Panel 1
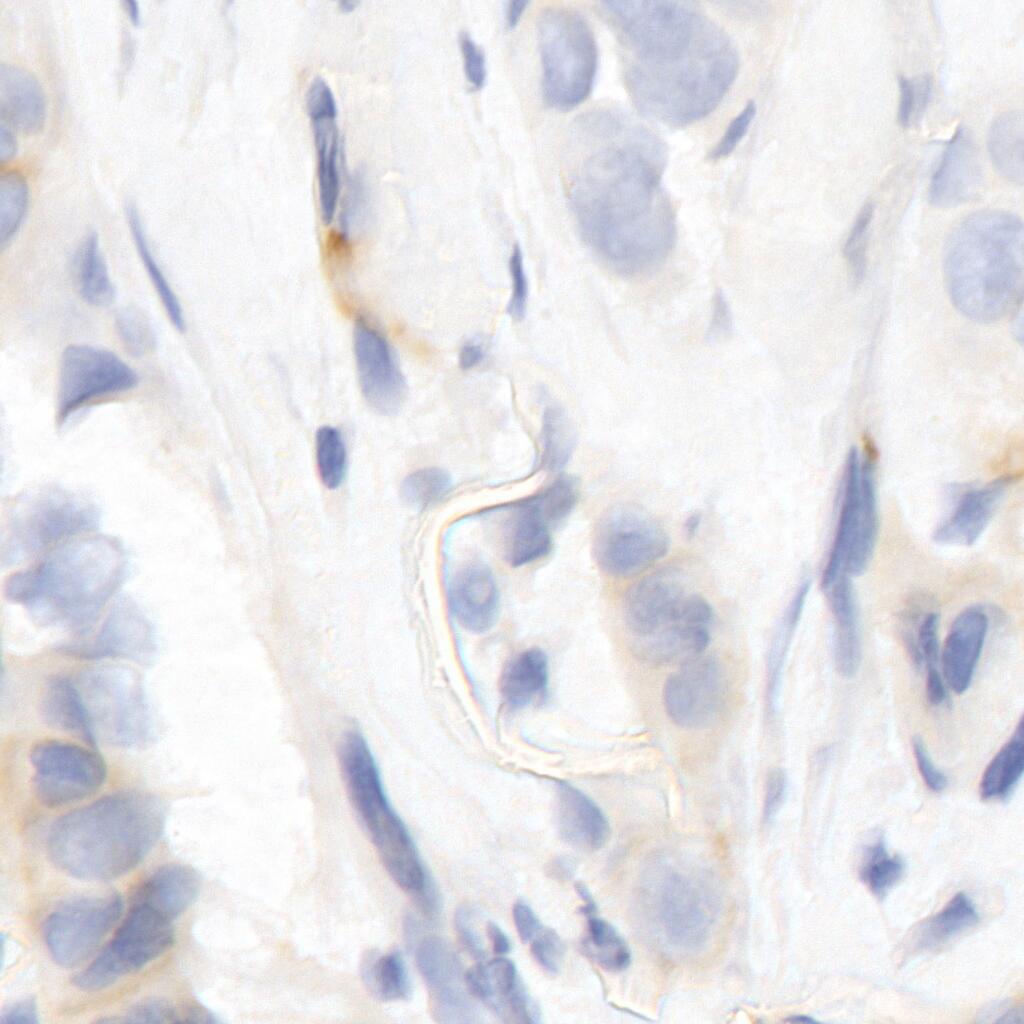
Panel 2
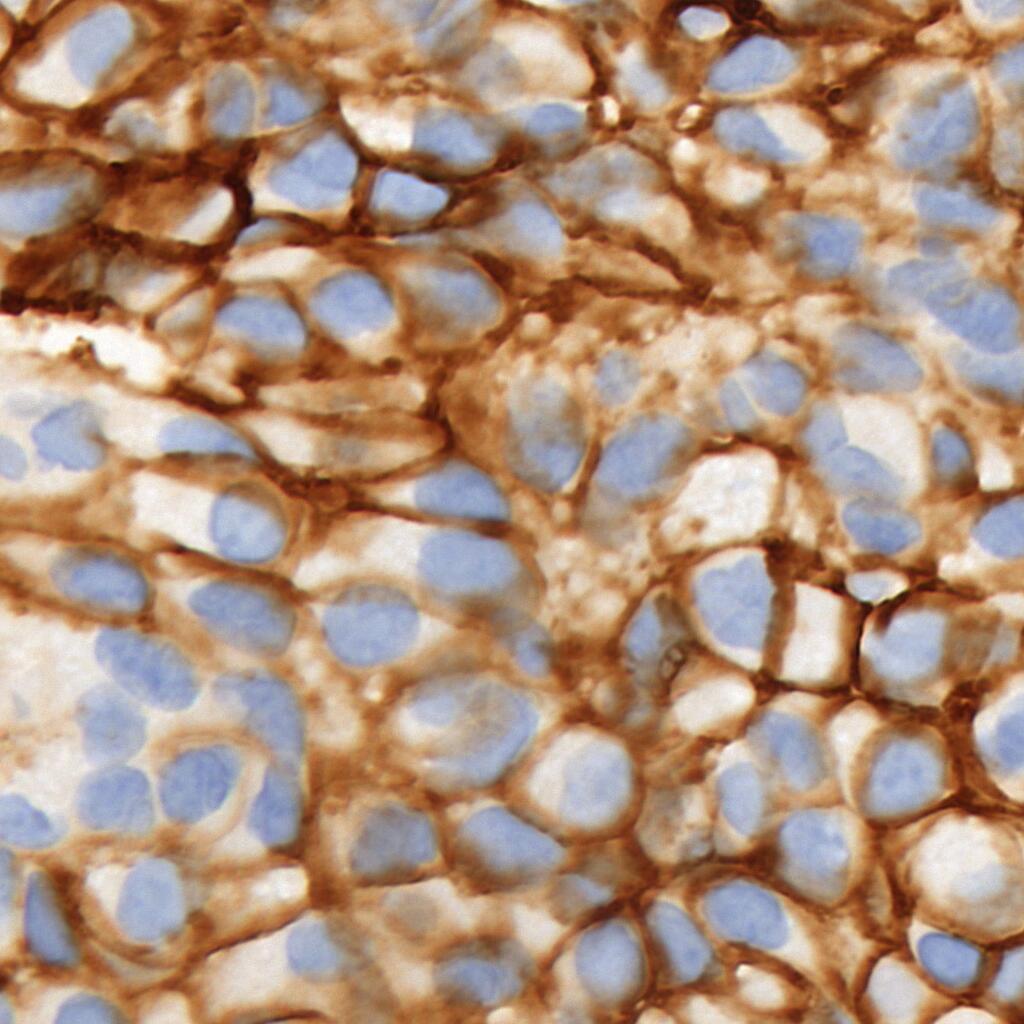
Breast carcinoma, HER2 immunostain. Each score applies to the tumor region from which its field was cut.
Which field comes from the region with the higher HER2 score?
The region of Panel 2 (3+) scores higher than the region of Panel 1 (1+).
Panel 1: negative.
Panel 2: positive.